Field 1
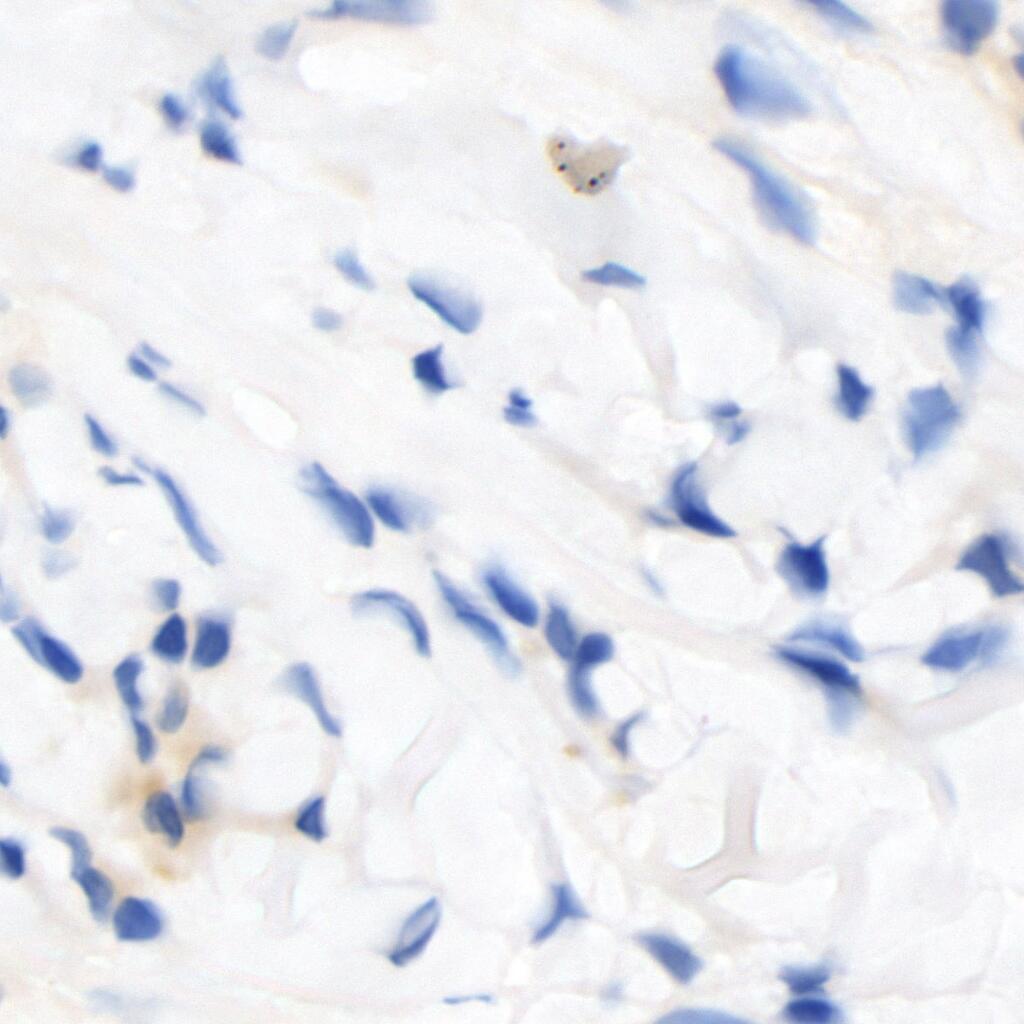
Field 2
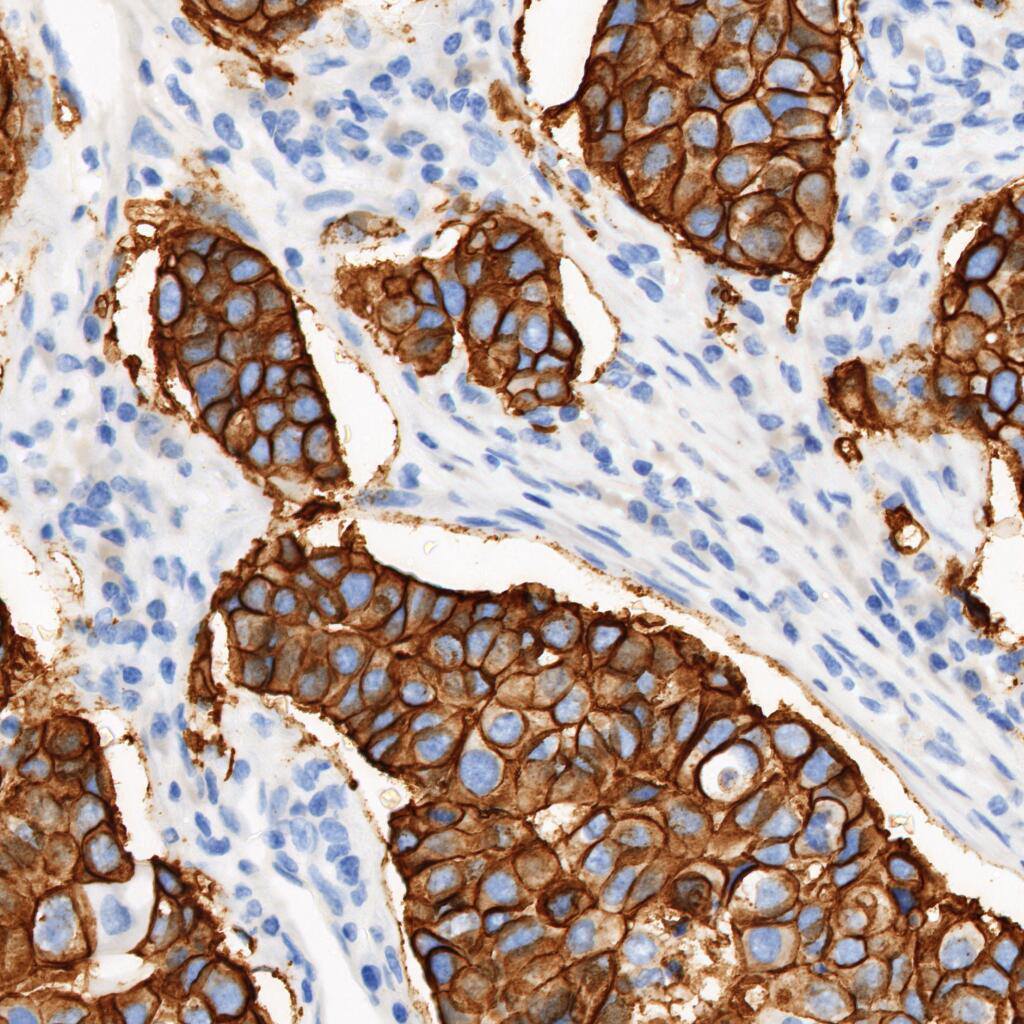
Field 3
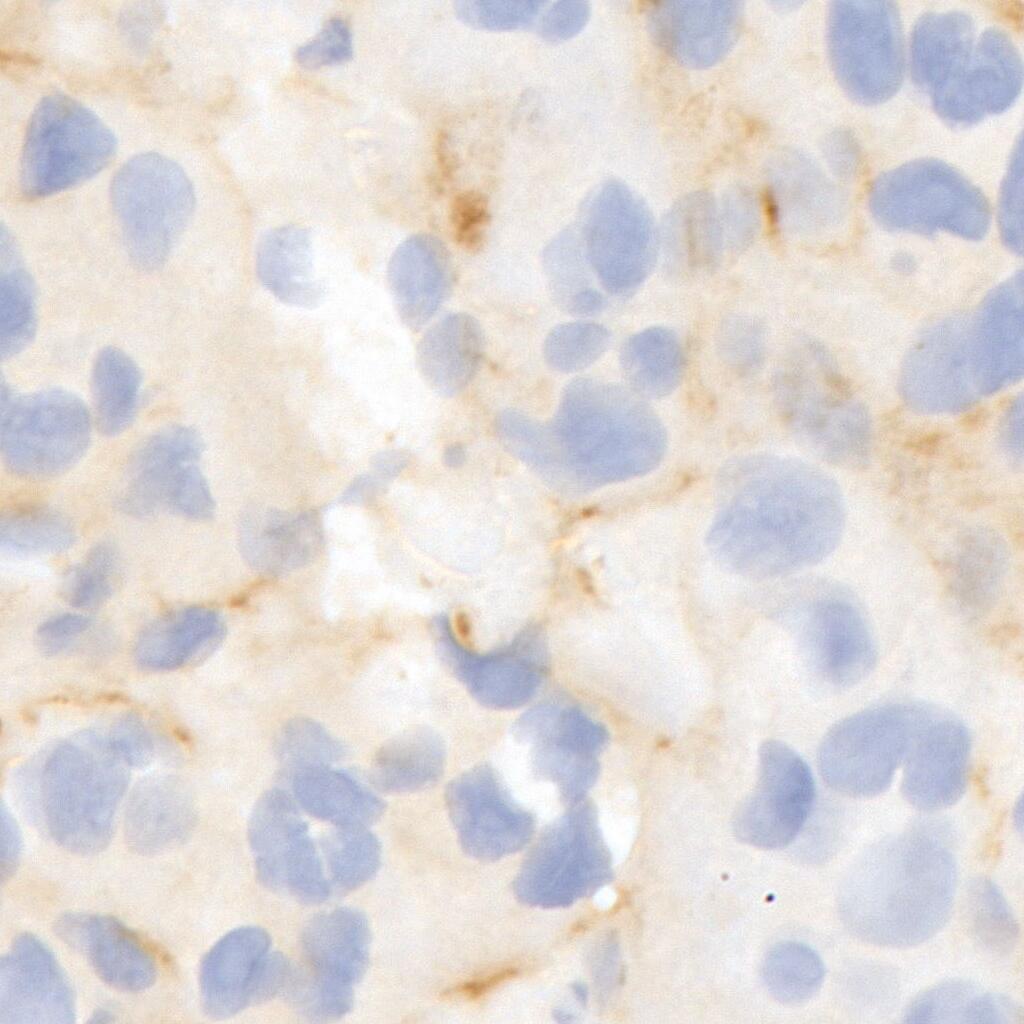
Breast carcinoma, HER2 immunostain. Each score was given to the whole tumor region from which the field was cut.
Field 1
{"region_her2_ihc_score": "0", "interpretation": "negative"}
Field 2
{"region_her2_score": "3+", "interpretation": "positive"}
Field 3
{"region_her2_score": "1+", "interpretation": "negative"}